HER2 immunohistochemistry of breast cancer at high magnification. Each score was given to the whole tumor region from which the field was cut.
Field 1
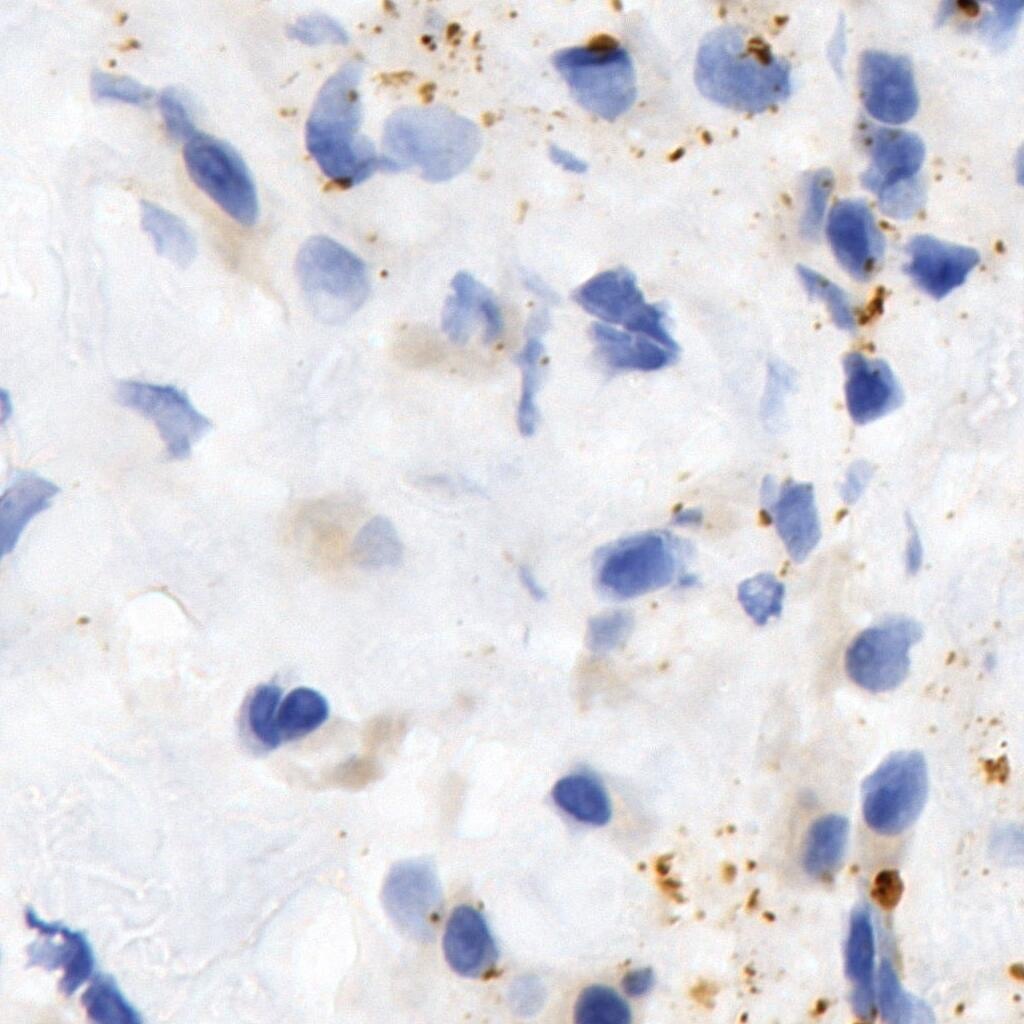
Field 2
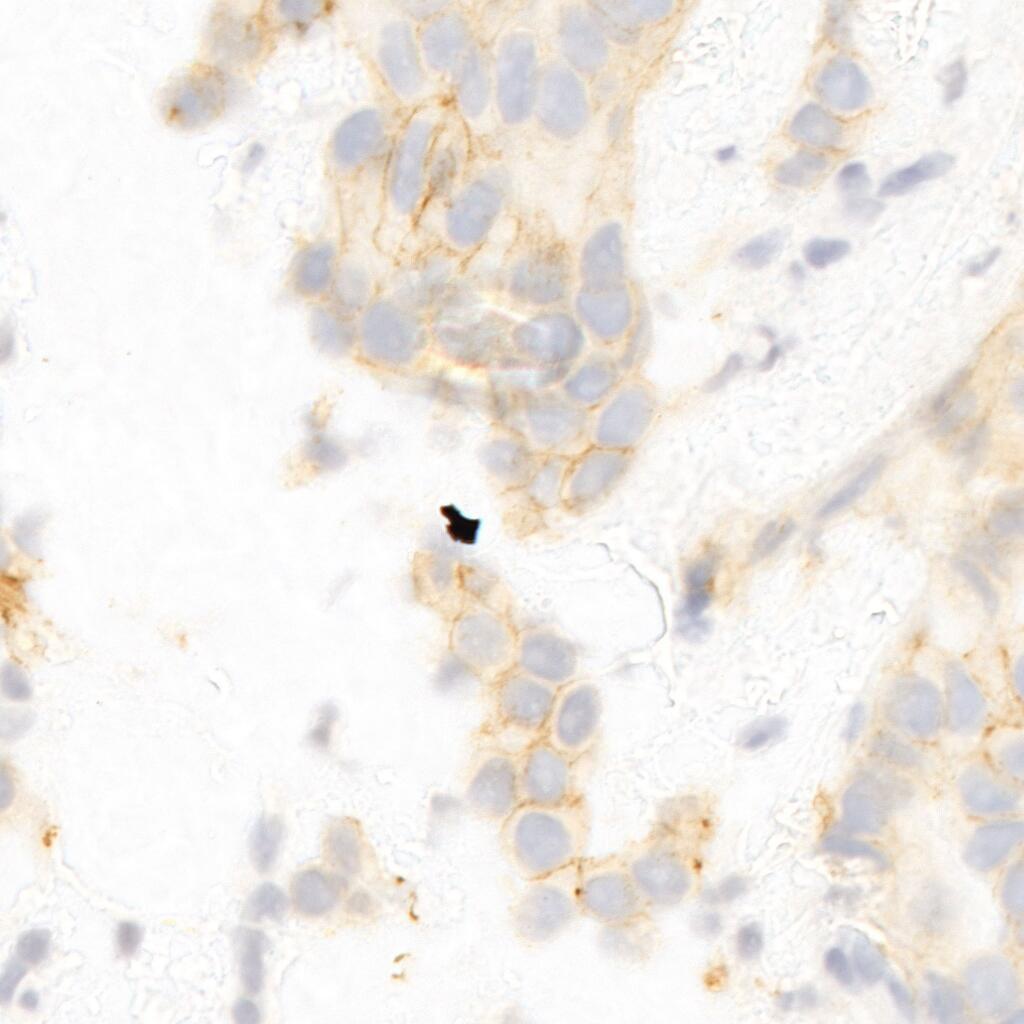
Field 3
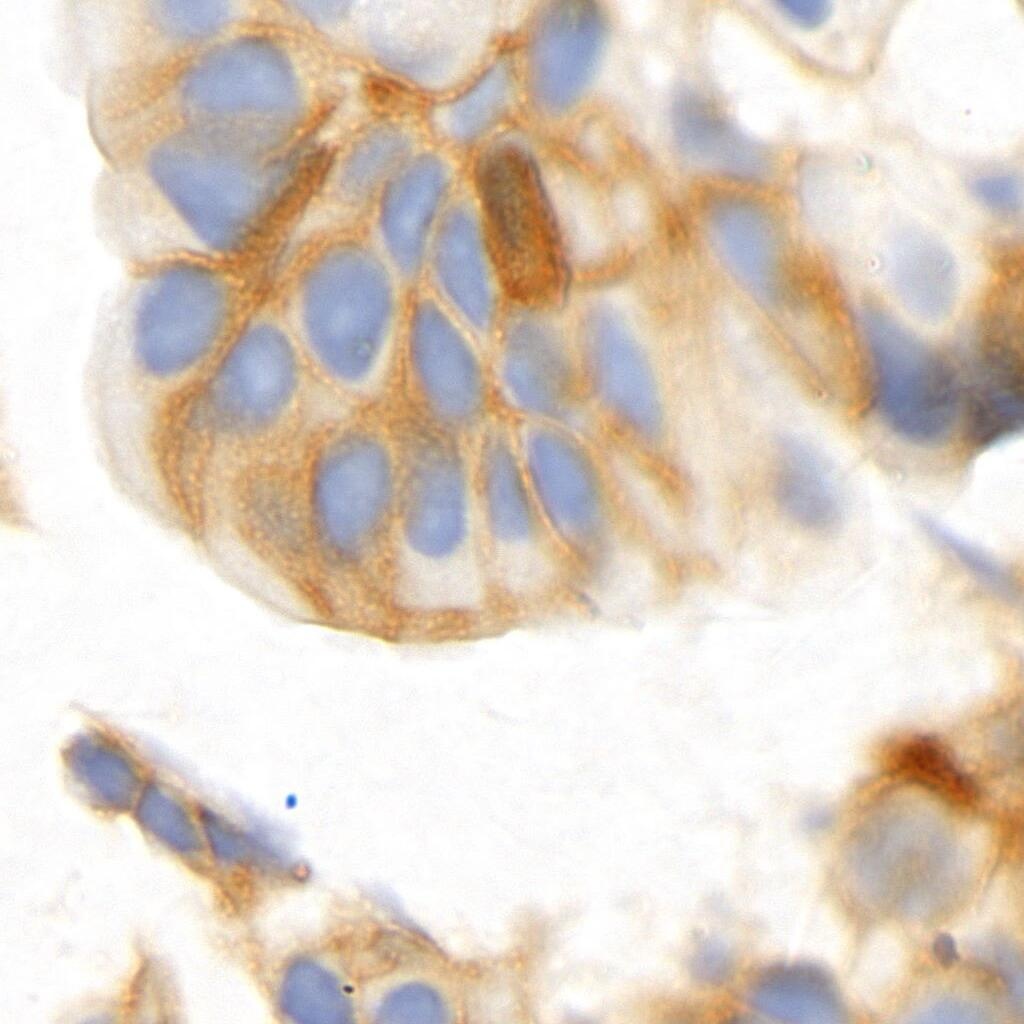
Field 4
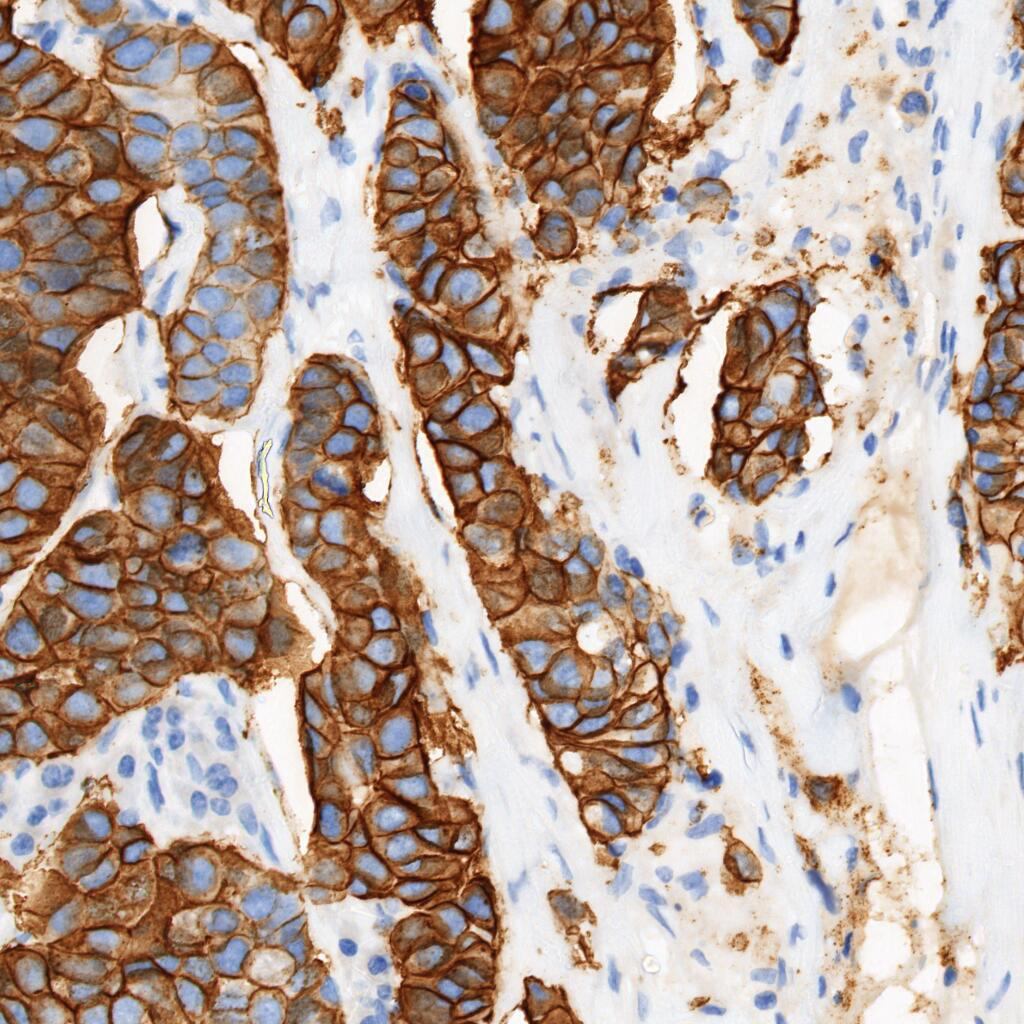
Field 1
{"region_her2_score": "0", "interpretation": "negative"}
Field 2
{"region_her2_score": "1+", "interpretation": "negative"}
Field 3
{"region_her2_ihc_score": "2+", "interpretation": "equivocal"}
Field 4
{"region_her2_score": "3+", "interpretation": "positive"}